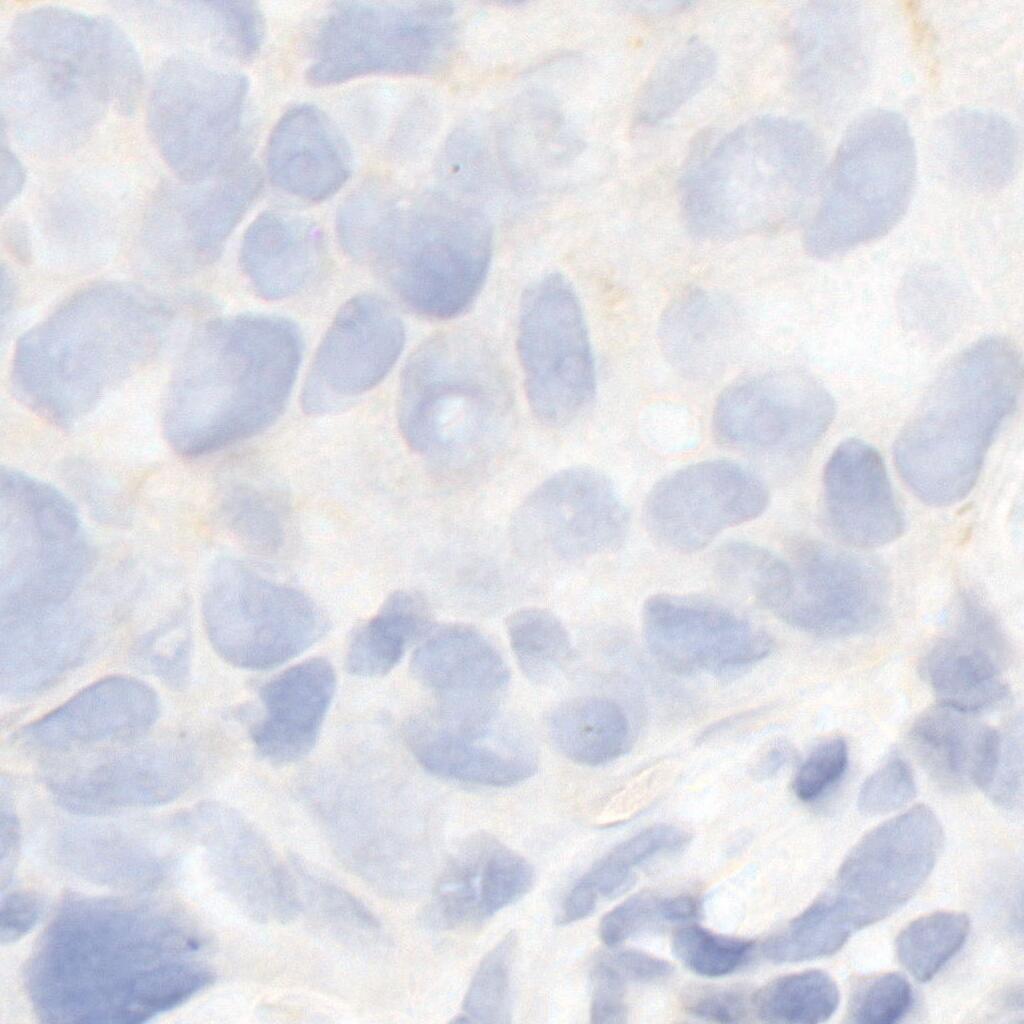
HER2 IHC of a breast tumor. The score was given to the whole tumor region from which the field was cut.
Region's HER2 IHC score: 0
Interpretation: negative